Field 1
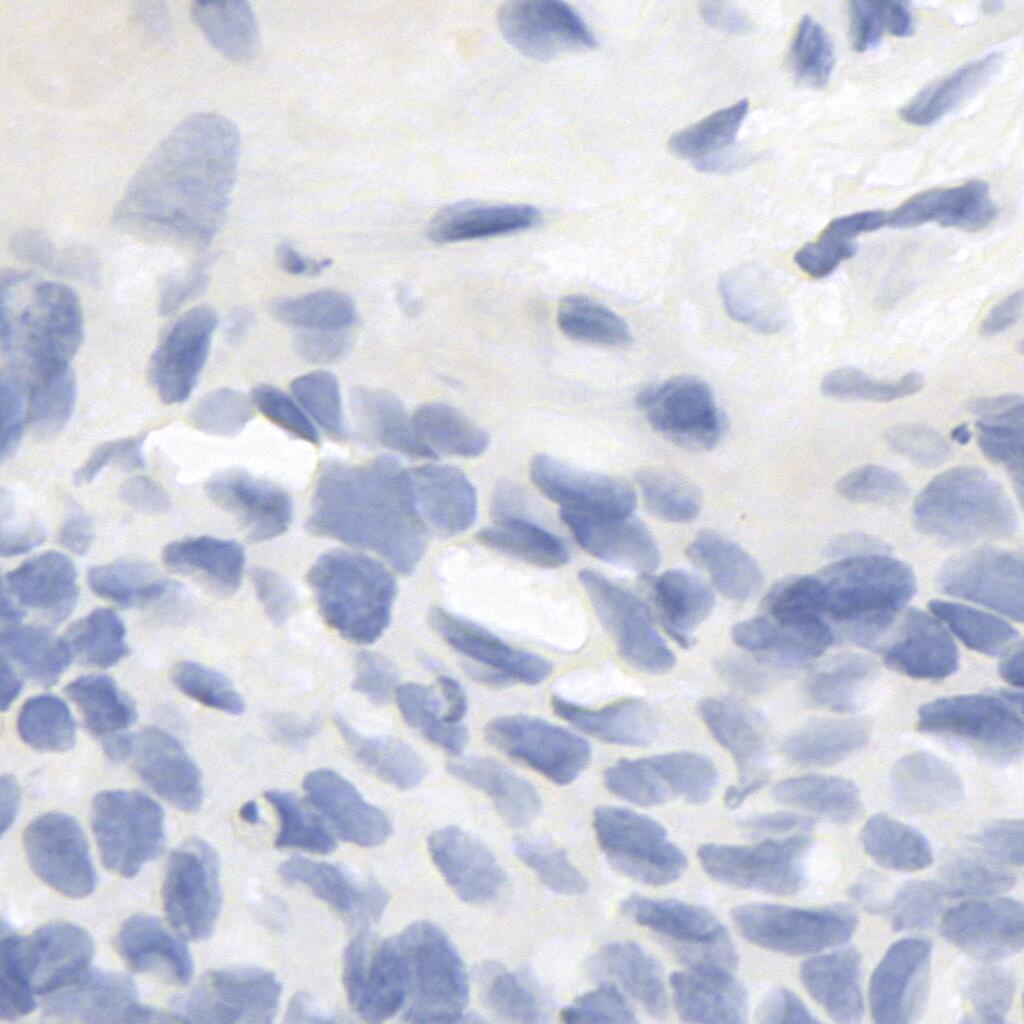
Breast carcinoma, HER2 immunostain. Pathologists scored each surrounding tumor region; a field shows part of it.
The region is negative for HER2 by immunohistochemistry (score 0).
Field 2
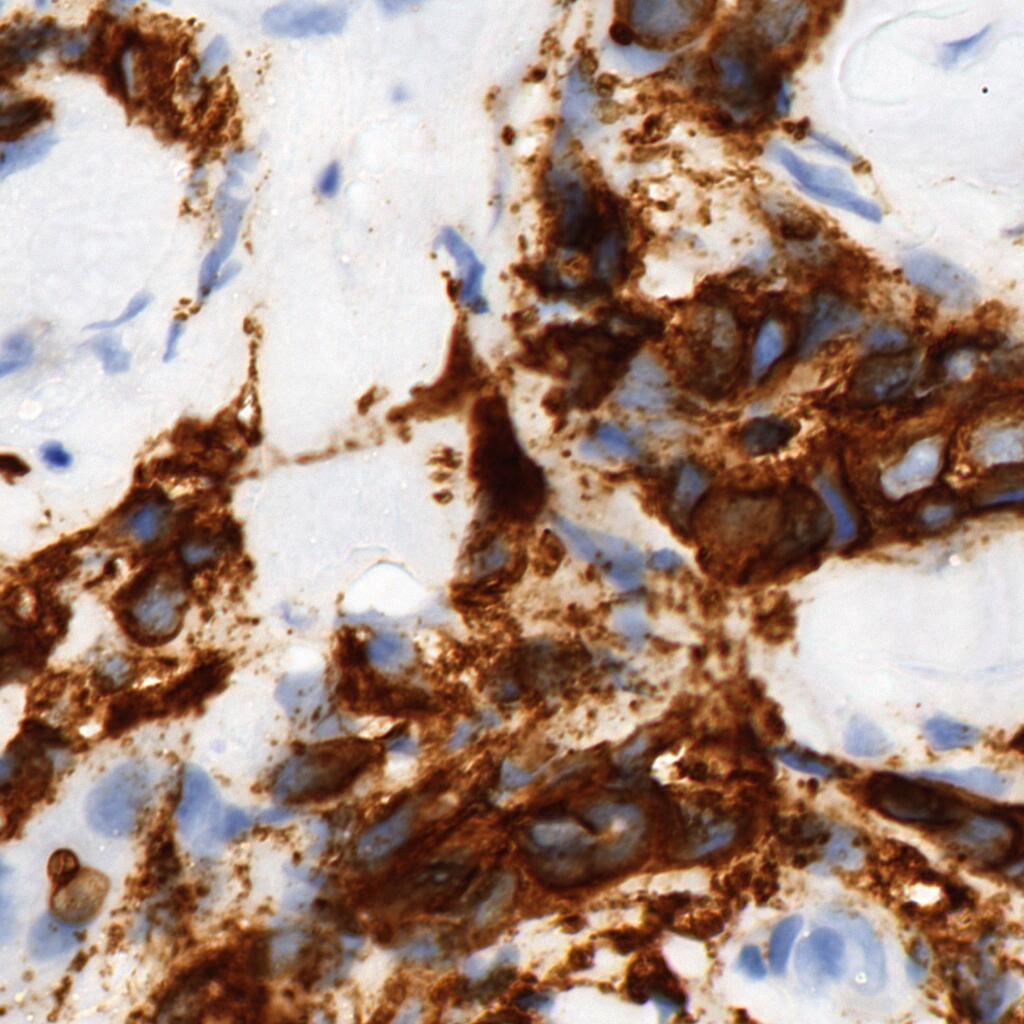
HER2 score of the region: 3+ (positive).
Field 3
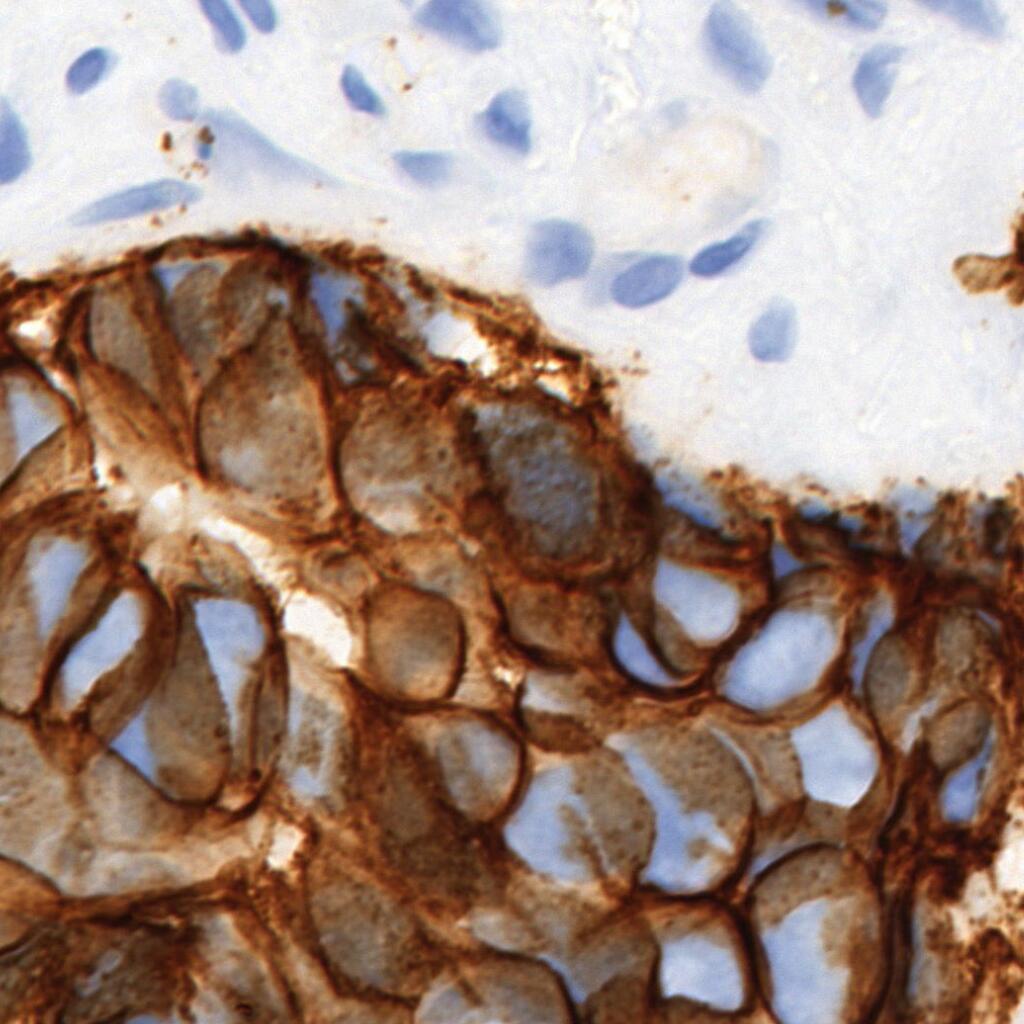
HER2 score of the region: 3+, positive.
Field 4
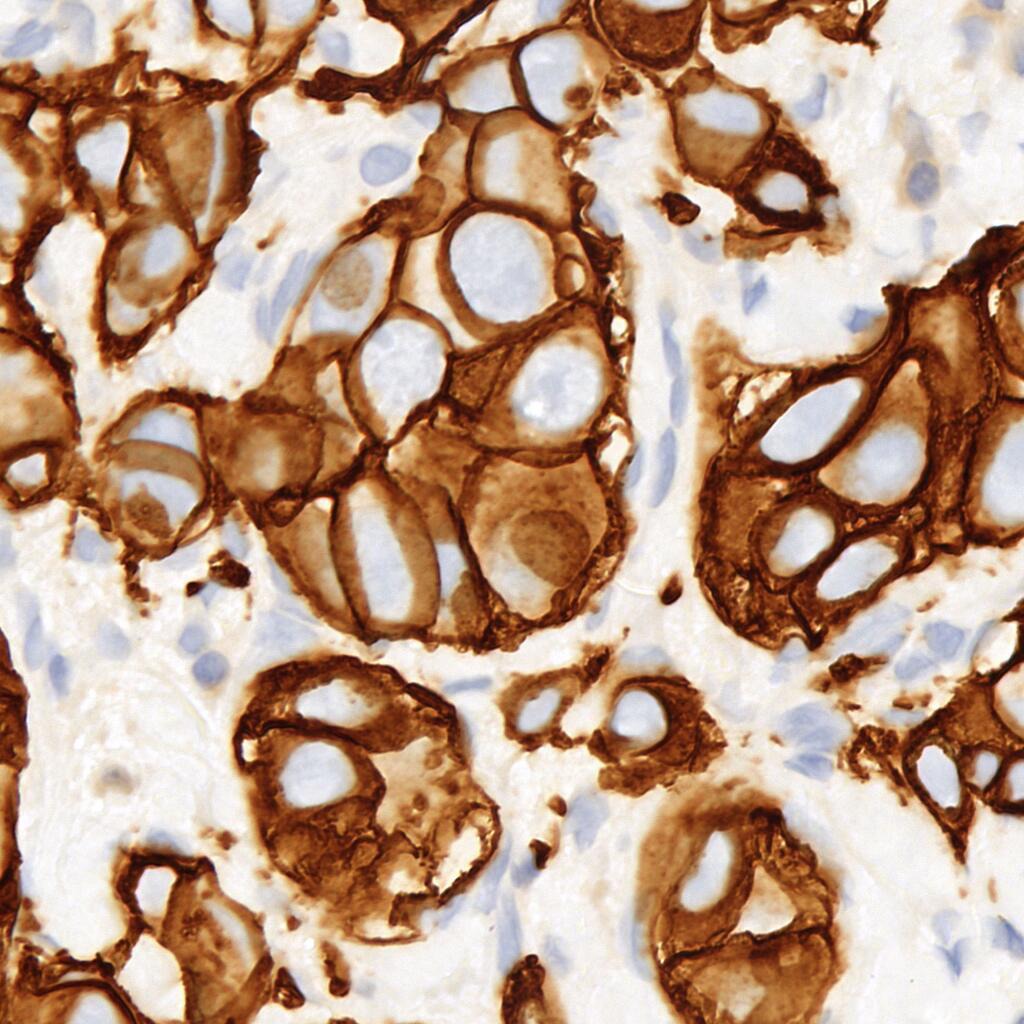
Region's HER2 IHC score: 3+, positive. This score means intense, complete circumferential membrane staining in over 10% of tumor cells.